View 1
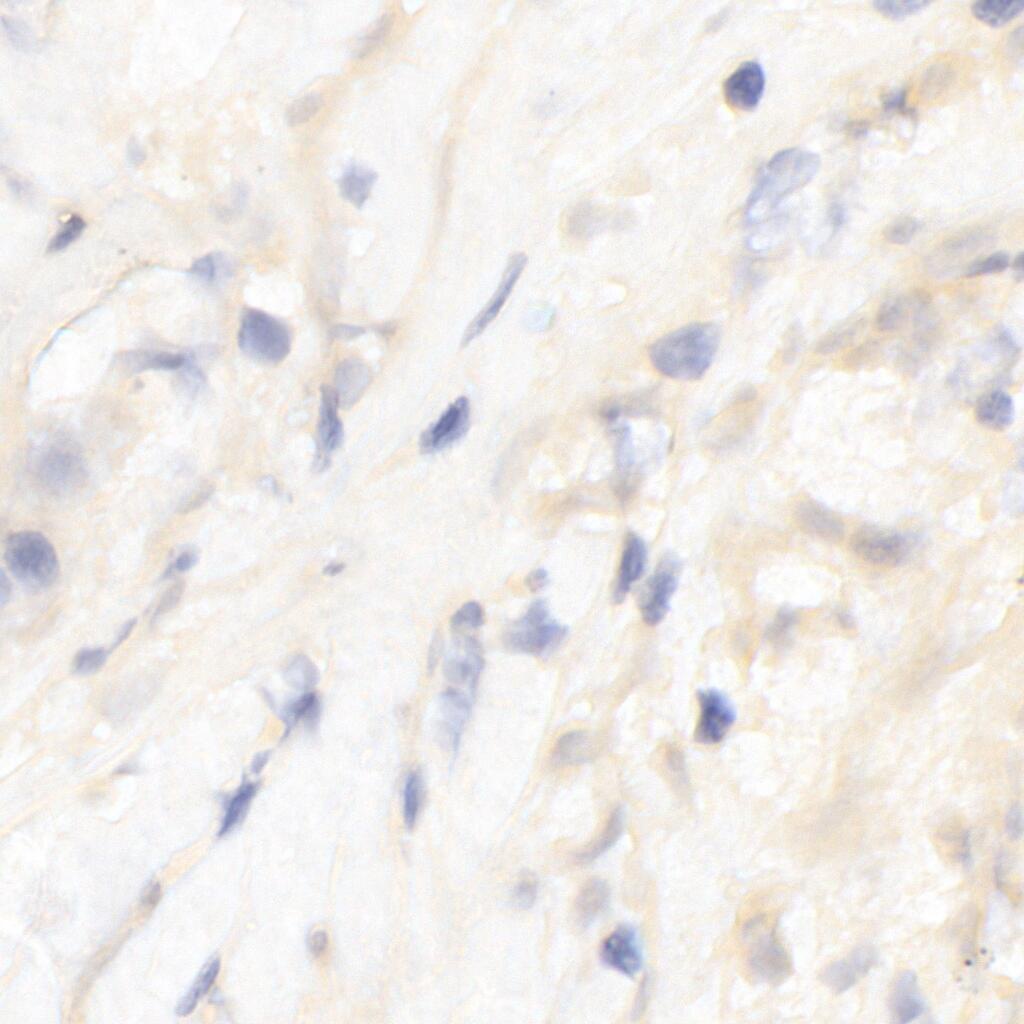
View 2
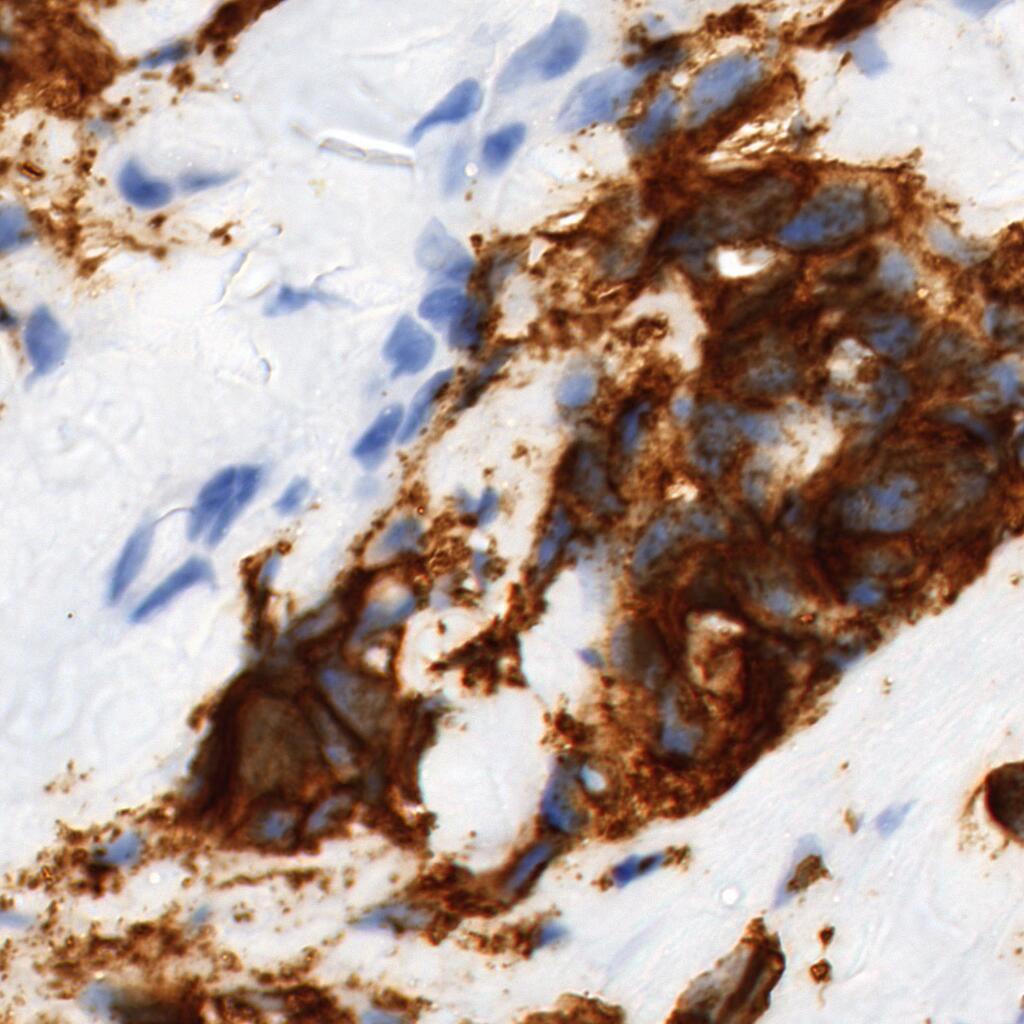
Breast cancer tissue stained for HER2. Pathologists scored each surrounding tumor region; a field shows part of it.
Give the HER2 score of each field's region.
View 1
IHC score of the tumor region: 0, negative. One field does not decide a patient's score, which is read over all tumor cells in the specimen.
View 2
Region's HER2 IHC score: 3+, positive. This score means strong, complete circumferential membrane staining in more than 10% of tumor cells.